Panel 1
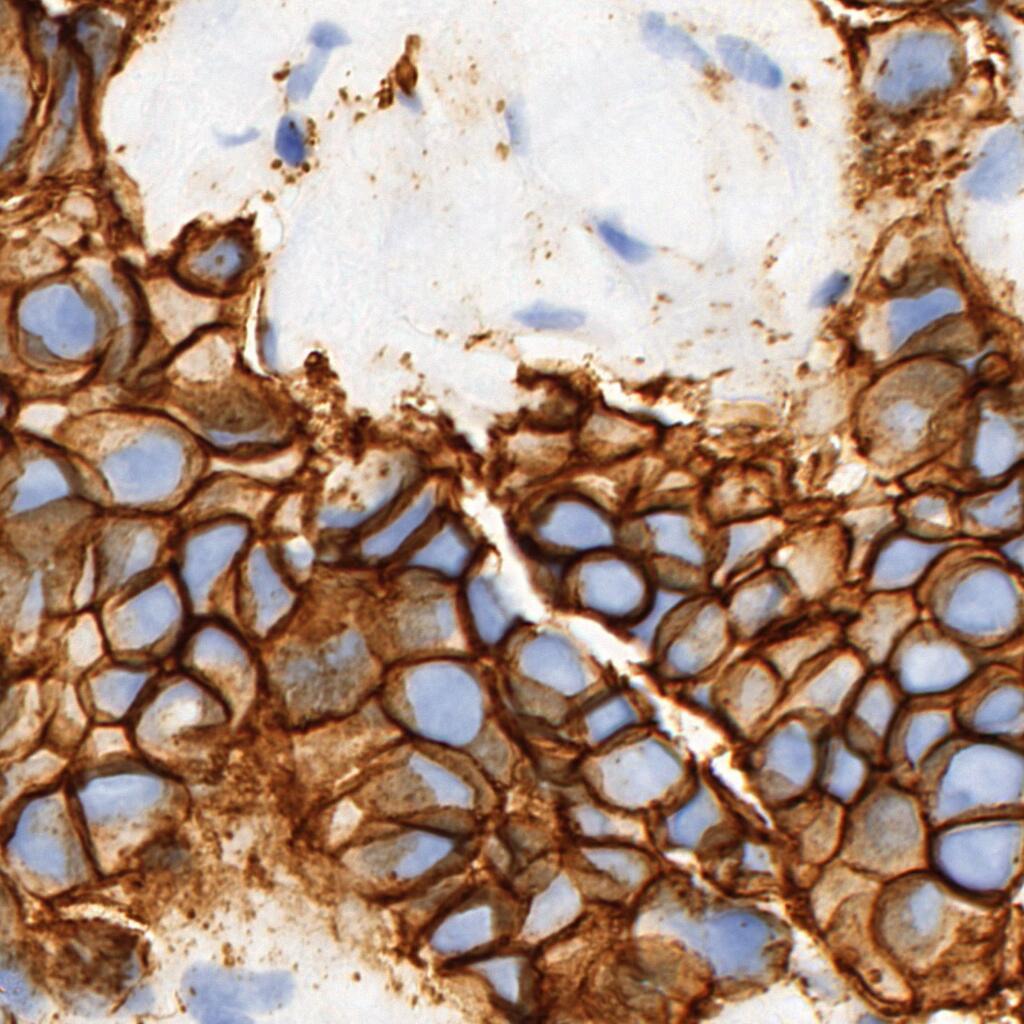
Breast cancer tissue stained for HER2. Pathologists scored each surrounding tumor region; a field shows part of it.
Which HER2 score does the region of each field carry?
The region scores 3+, a score defined as strong, complete circumferential membrane staining in more than 10% of tumor cells. The result is positive.
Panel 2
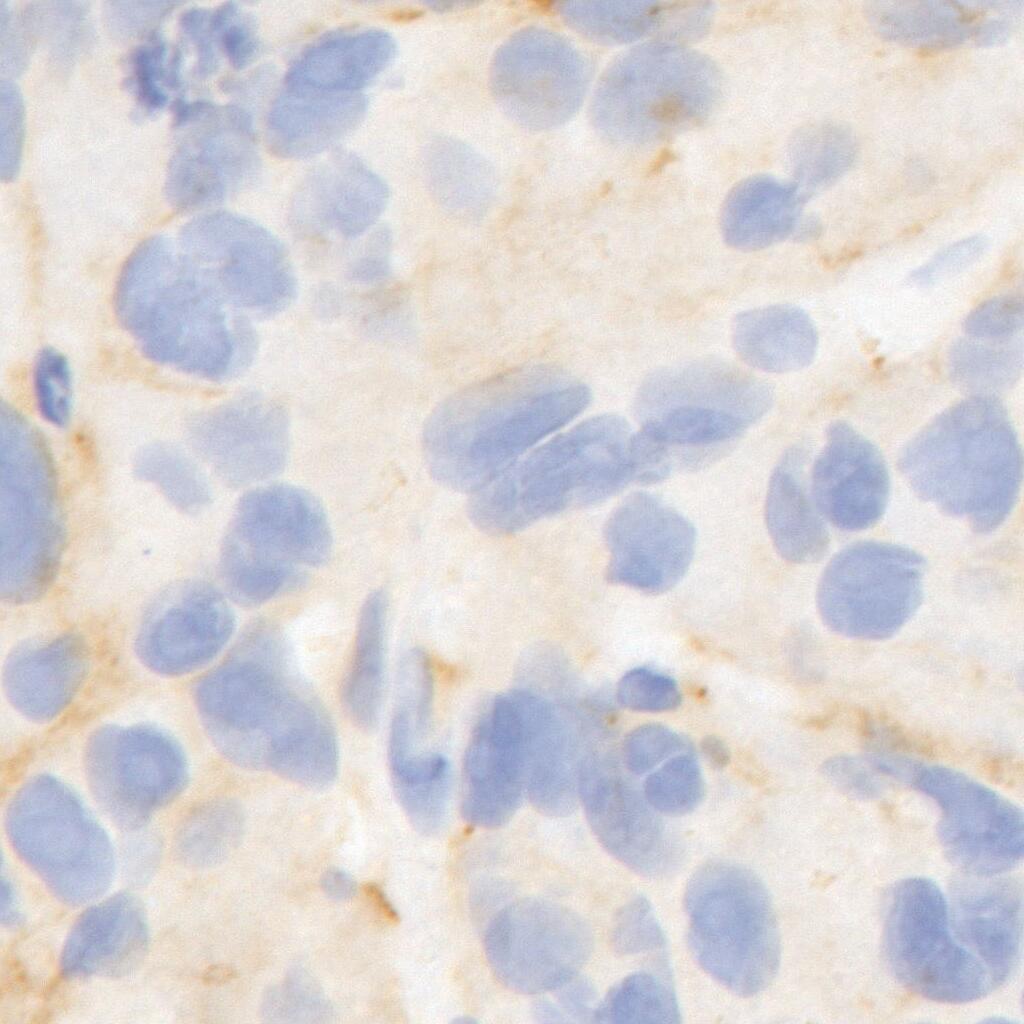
The region is negative for HER2 by immunohistochemistry (score 1+).